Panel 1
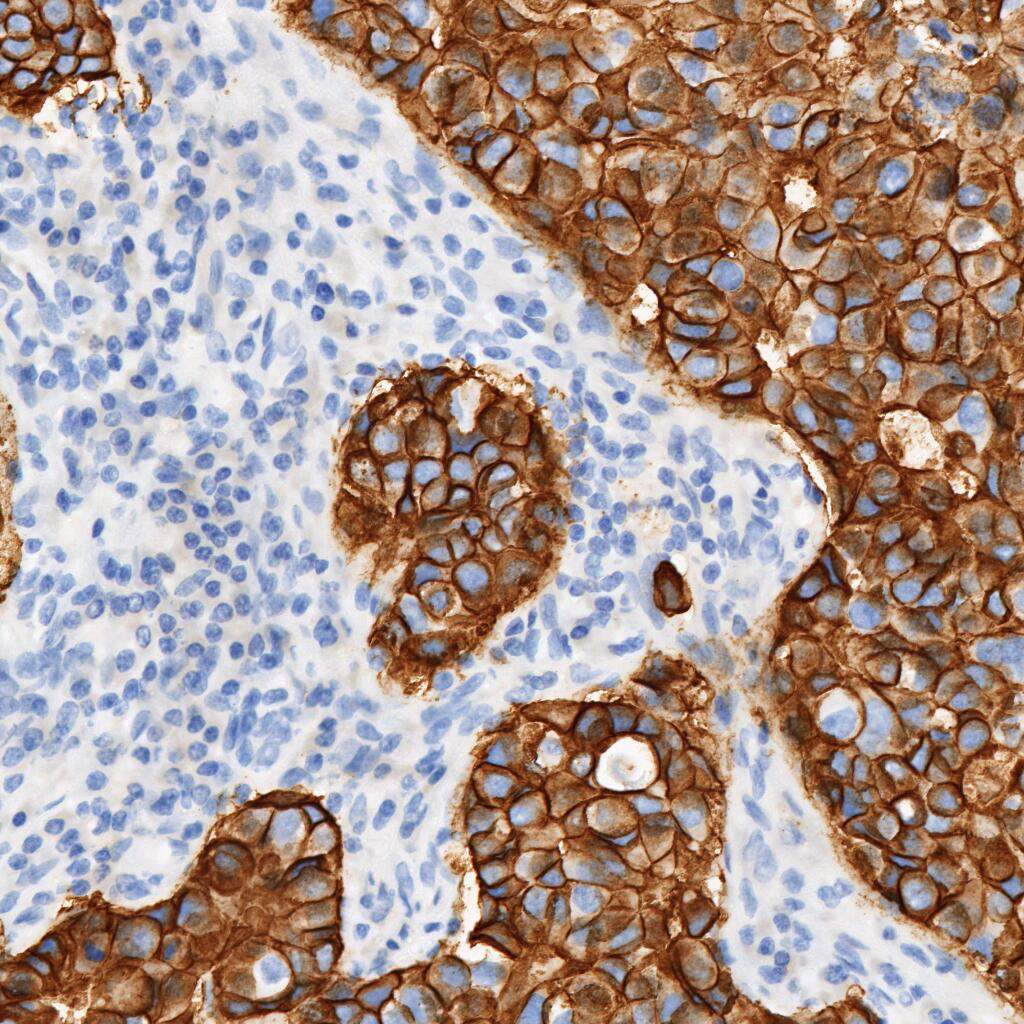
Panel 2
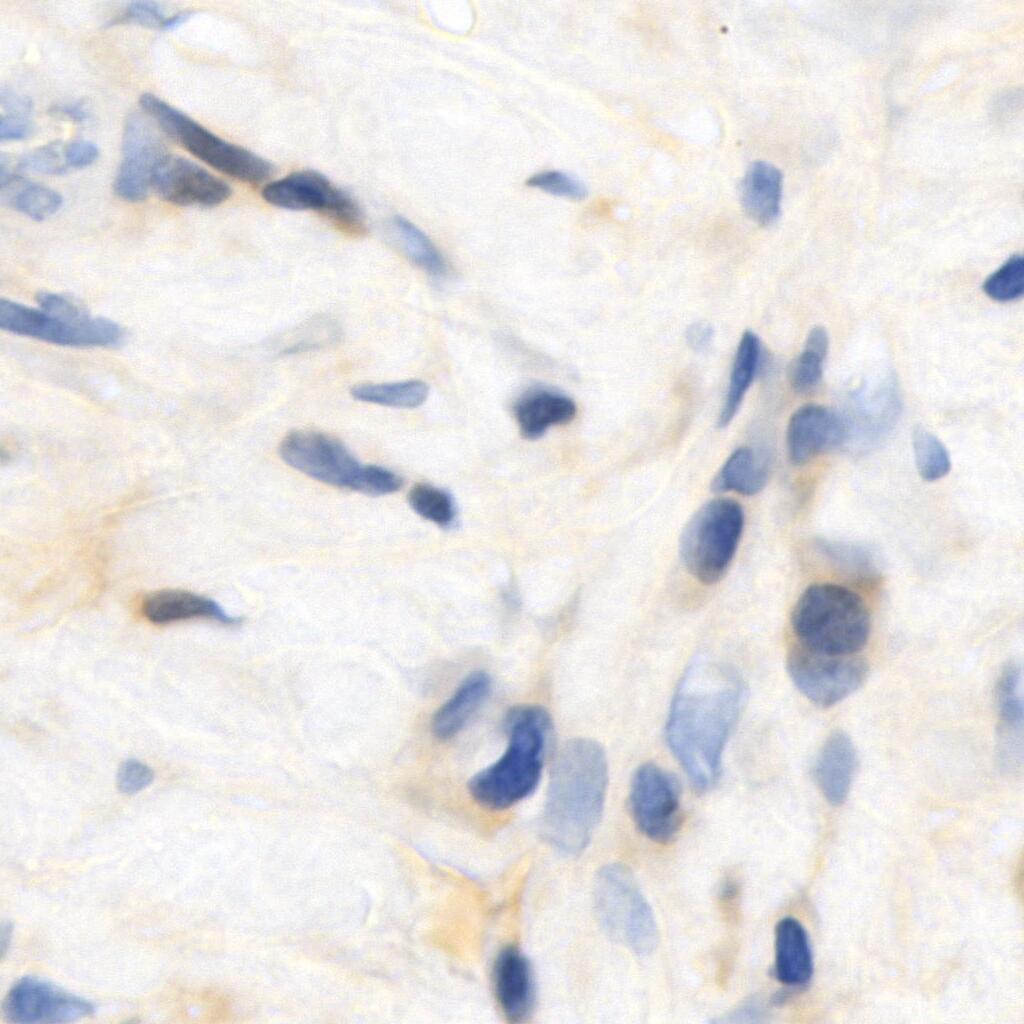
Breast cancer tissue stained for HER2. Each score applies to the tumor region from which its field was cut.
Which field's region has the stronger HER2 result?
The region of Panel 1 (3+) scores higher than the region of Panel 2 (0).
Panel 1: positive.
Panel 2: negative.